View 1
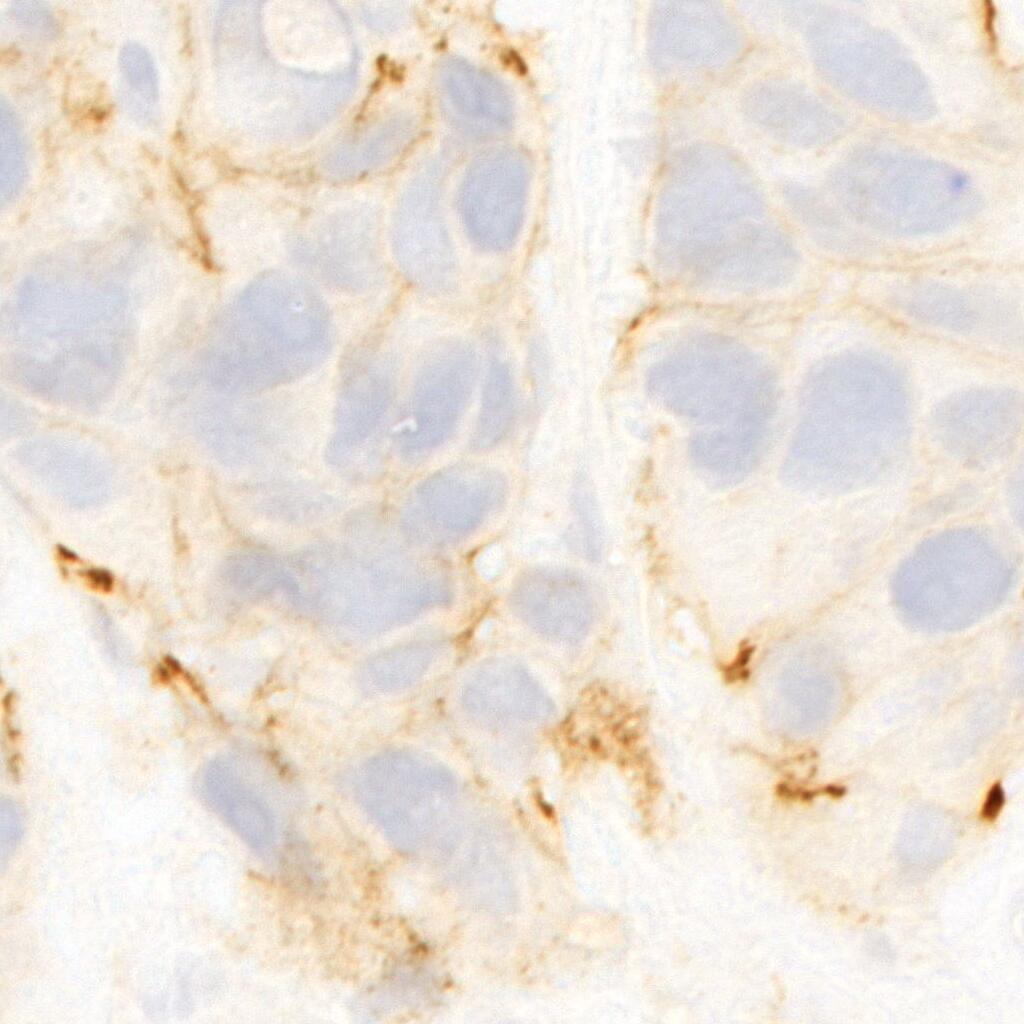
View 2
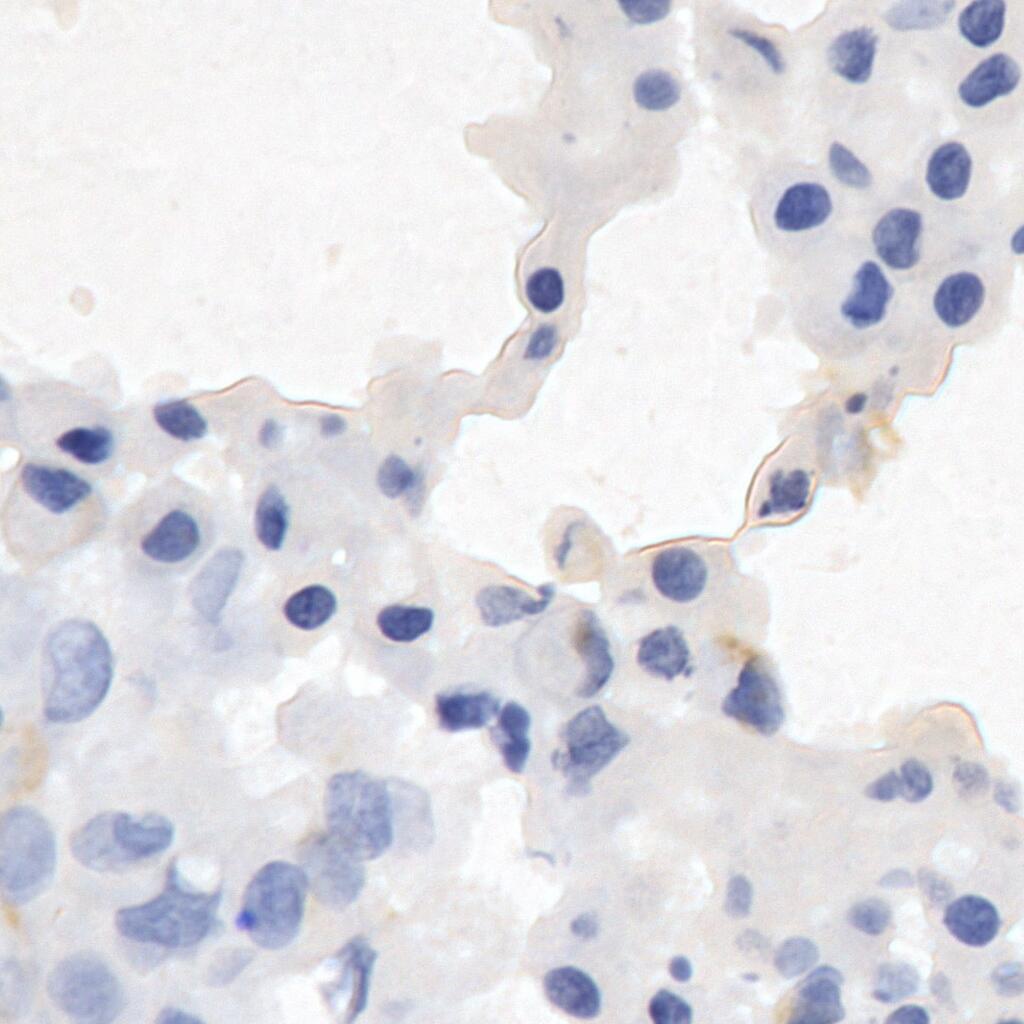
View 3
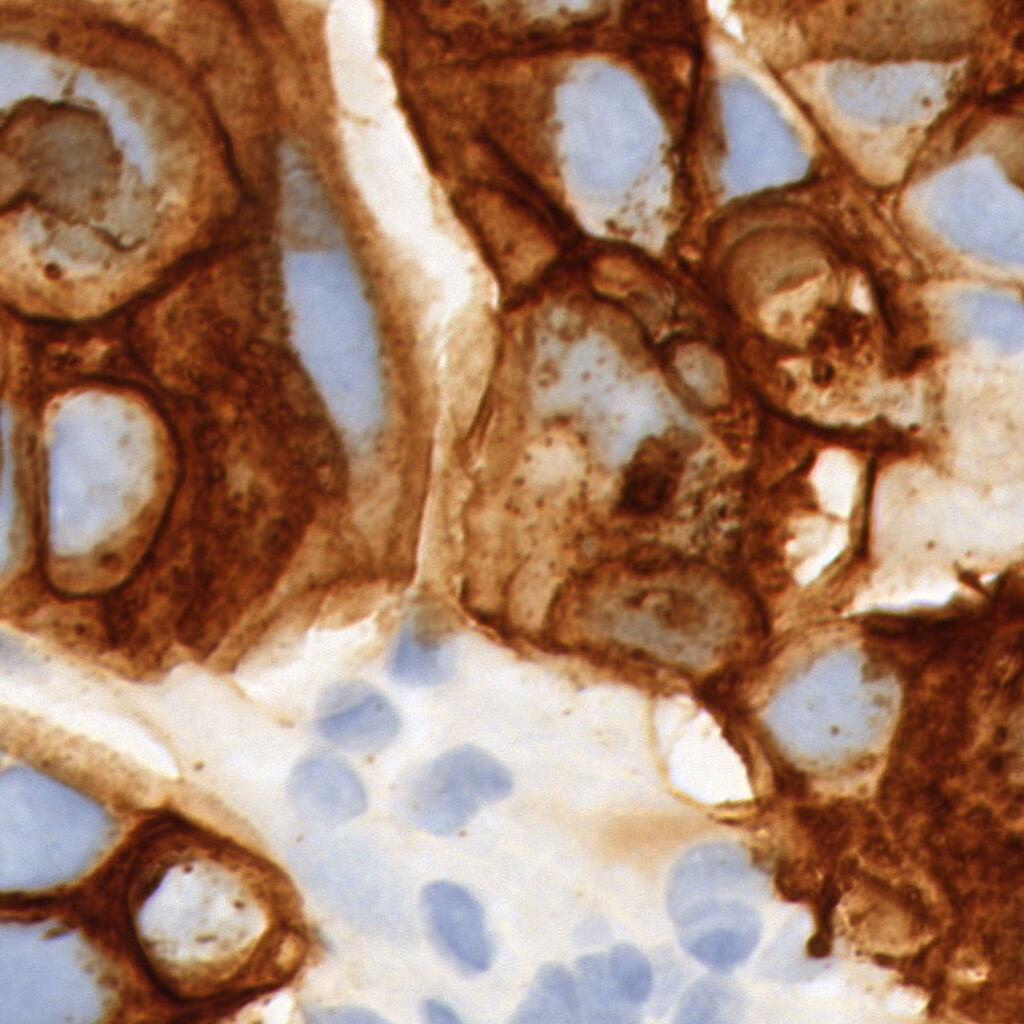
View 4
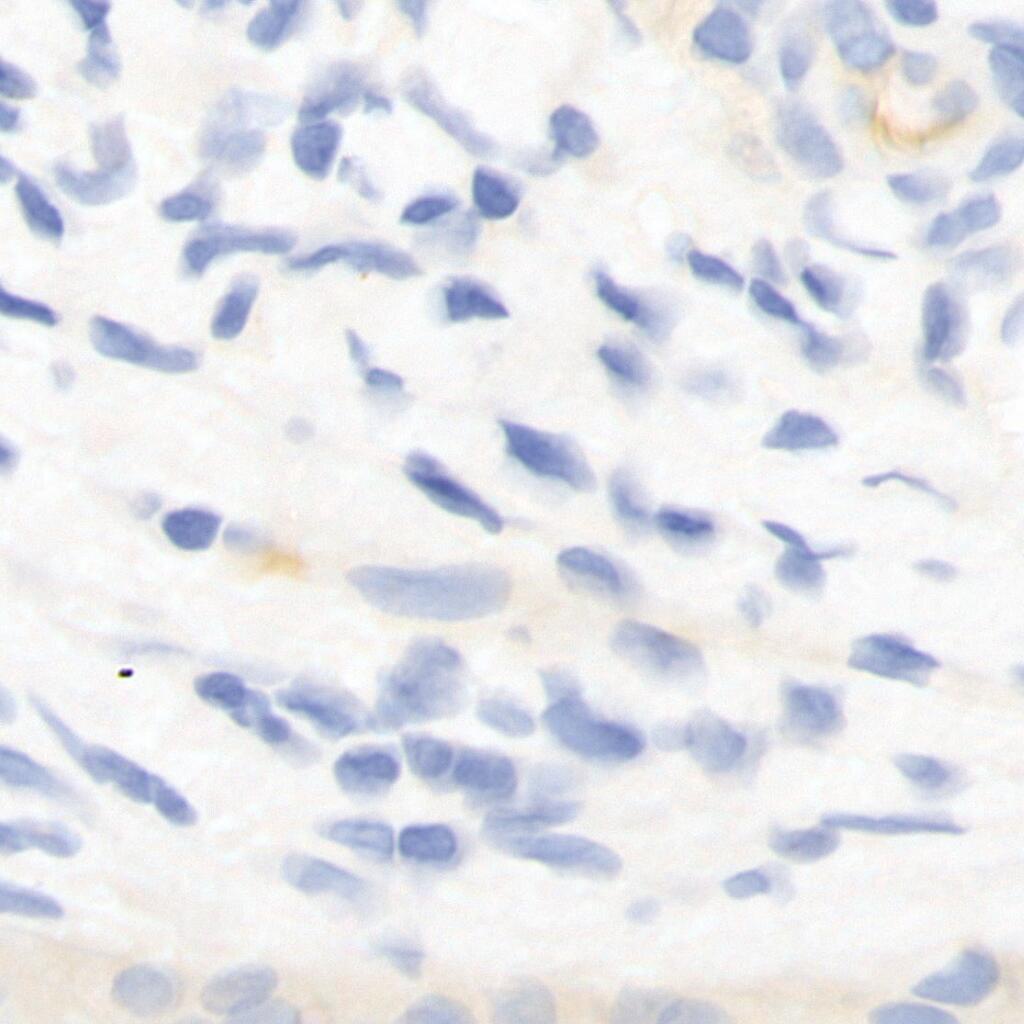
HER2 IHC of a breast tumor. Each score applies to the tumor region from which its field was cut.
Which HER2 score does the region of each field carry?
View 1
HER2 score of the region: 1+, negative.
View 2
The region scores 0, which is negative.
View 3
HER2 score of the region: 3+, positive. This score means strong, complete circumferential membrane staining in more than 10% of tumor cells.
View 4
The region scores 0, which is negative.